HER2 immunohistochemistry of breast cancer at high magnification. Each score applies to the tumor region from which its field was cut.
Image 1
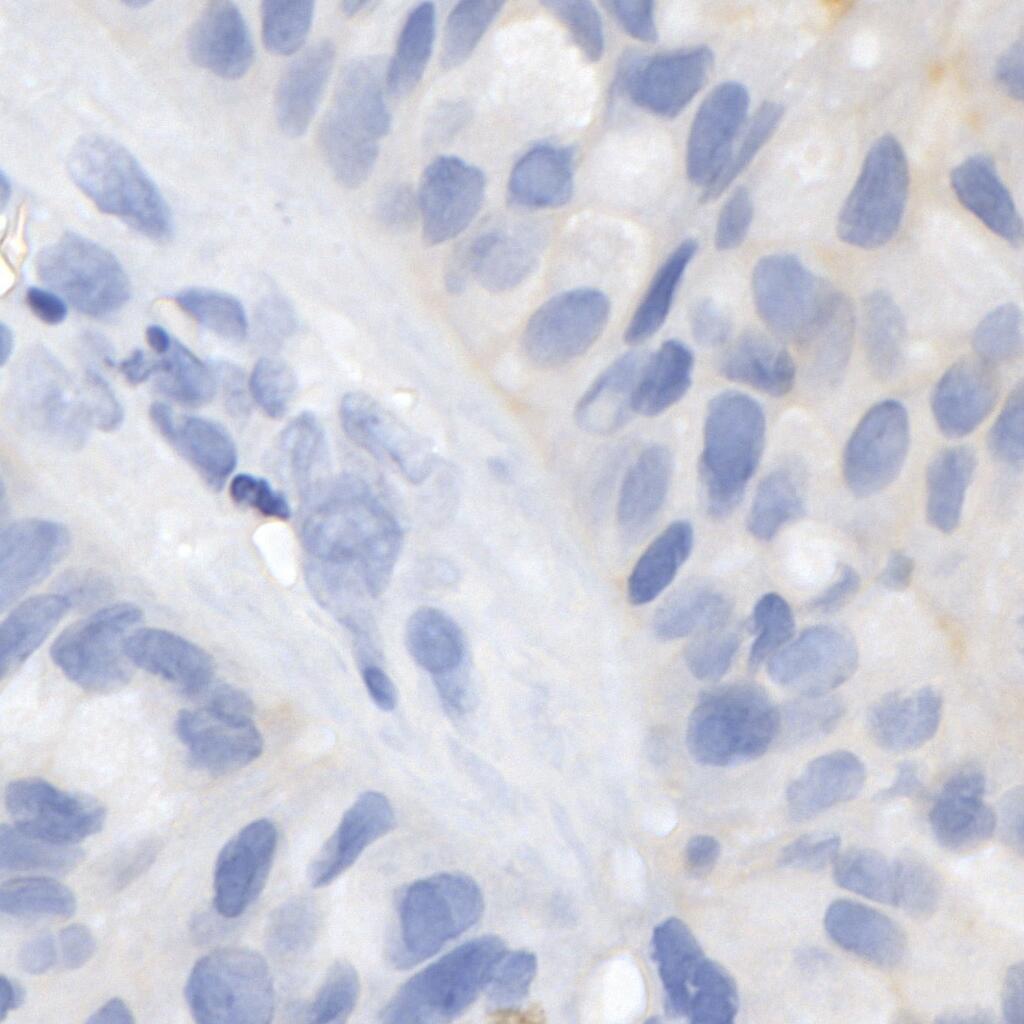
Region's HER2 IHC score: 0 (negative).
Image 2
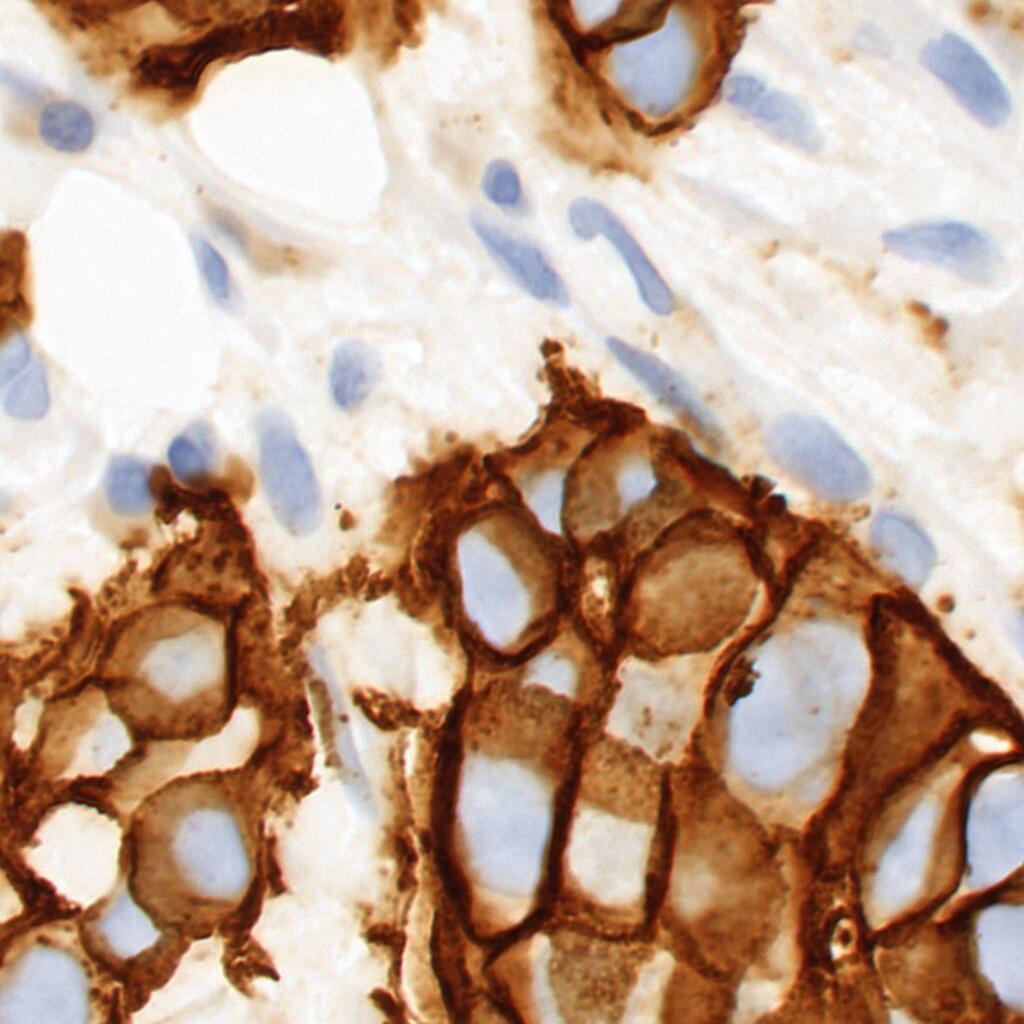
HER2 score of the region: 3+ (positive).
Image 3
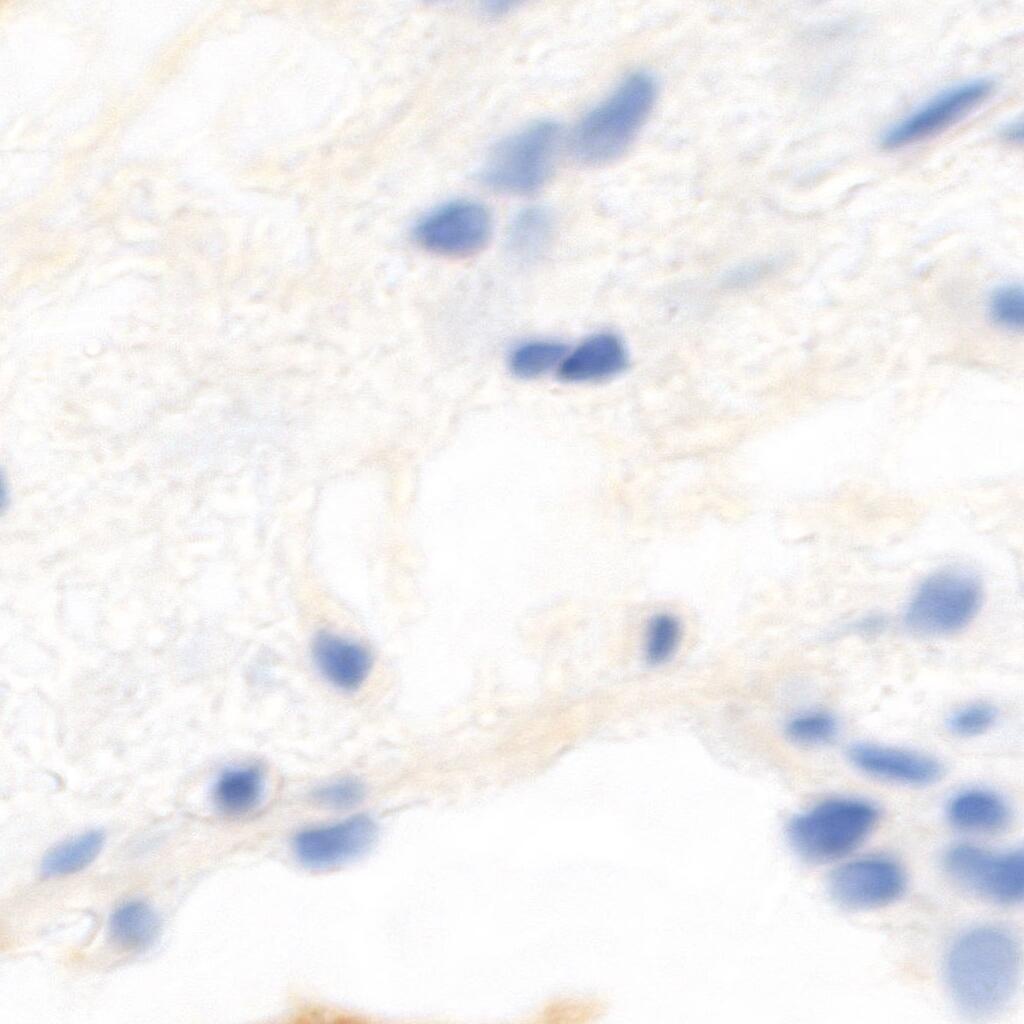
HER2 score of the region: 0, negative.